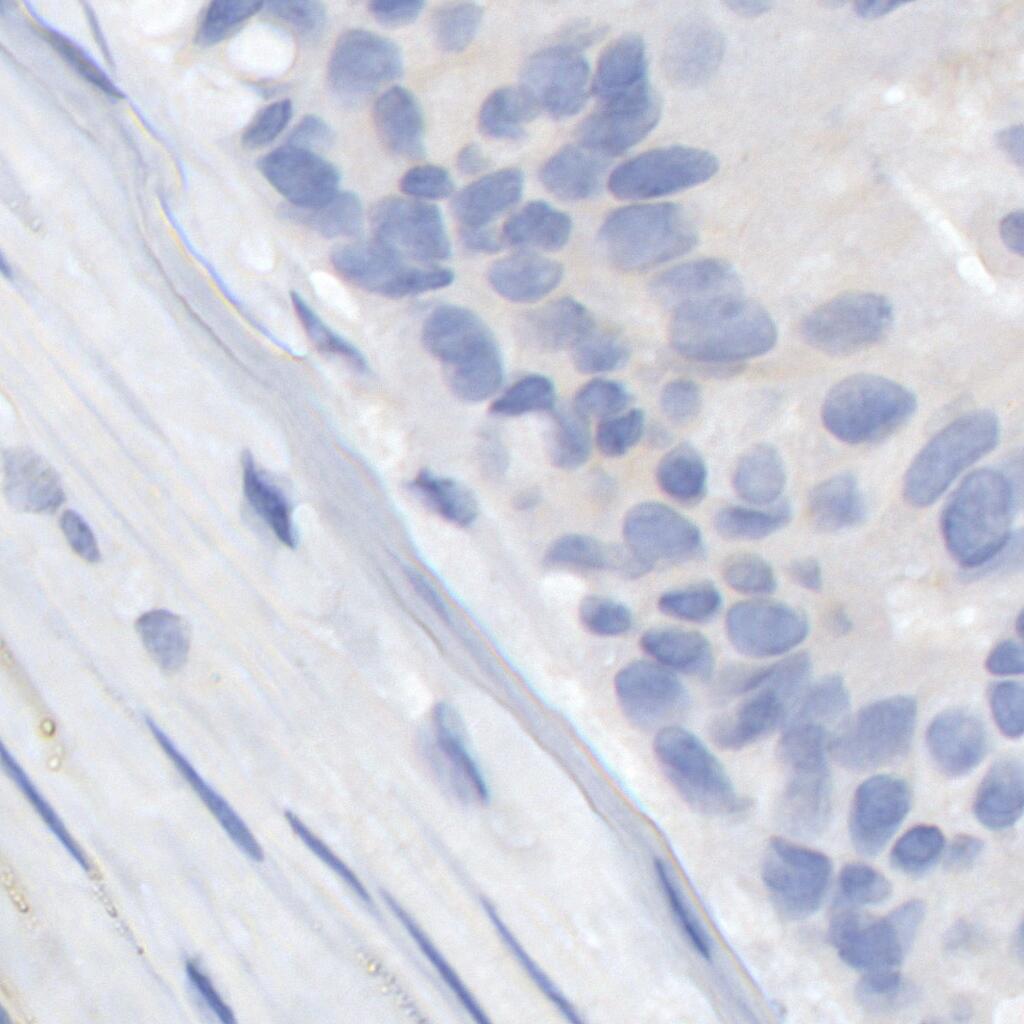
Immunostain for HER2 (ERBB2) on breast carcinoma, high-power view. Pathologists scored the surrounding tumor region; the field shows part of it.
IHC score of the tumor region: 0, negative.